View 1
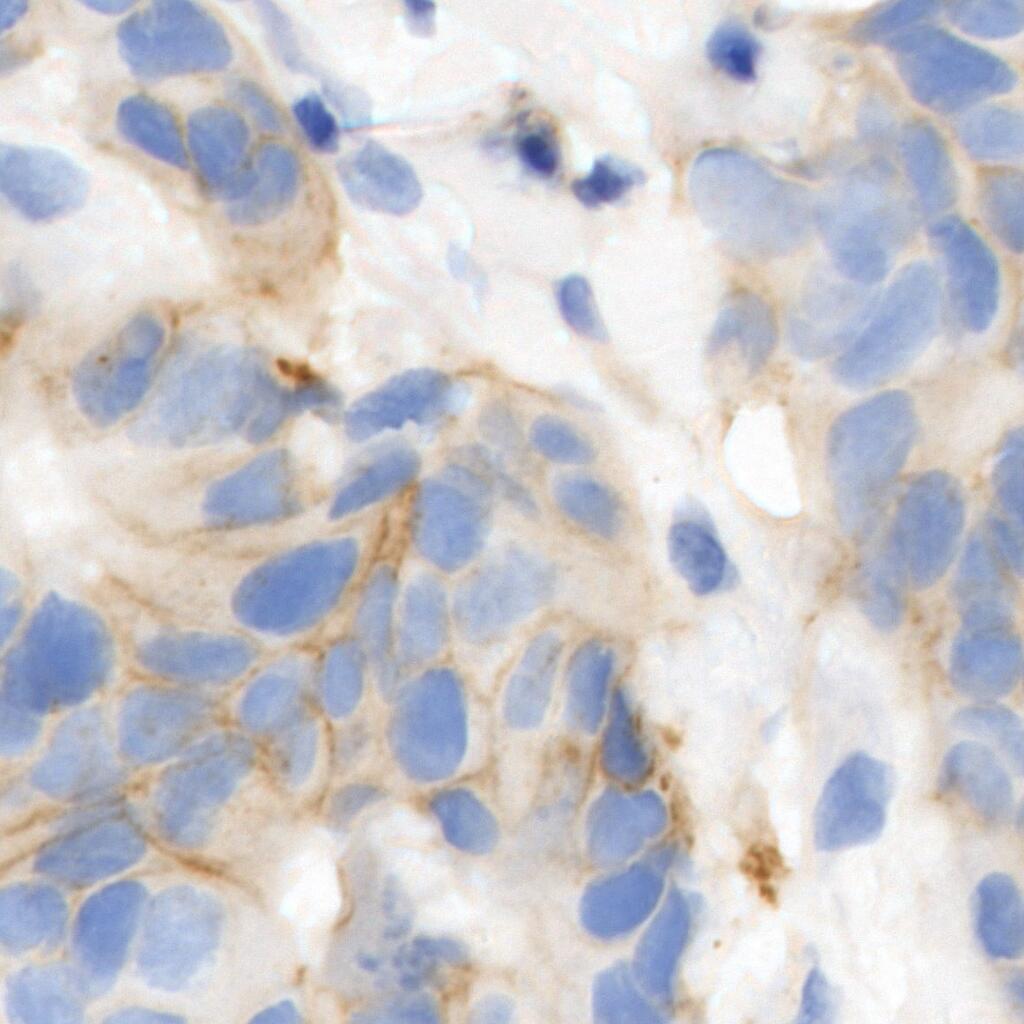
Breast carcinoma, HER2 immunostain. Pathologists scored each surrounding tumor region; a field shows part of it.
The region is negative for HER2 by immunohistochemistry (score 1+).
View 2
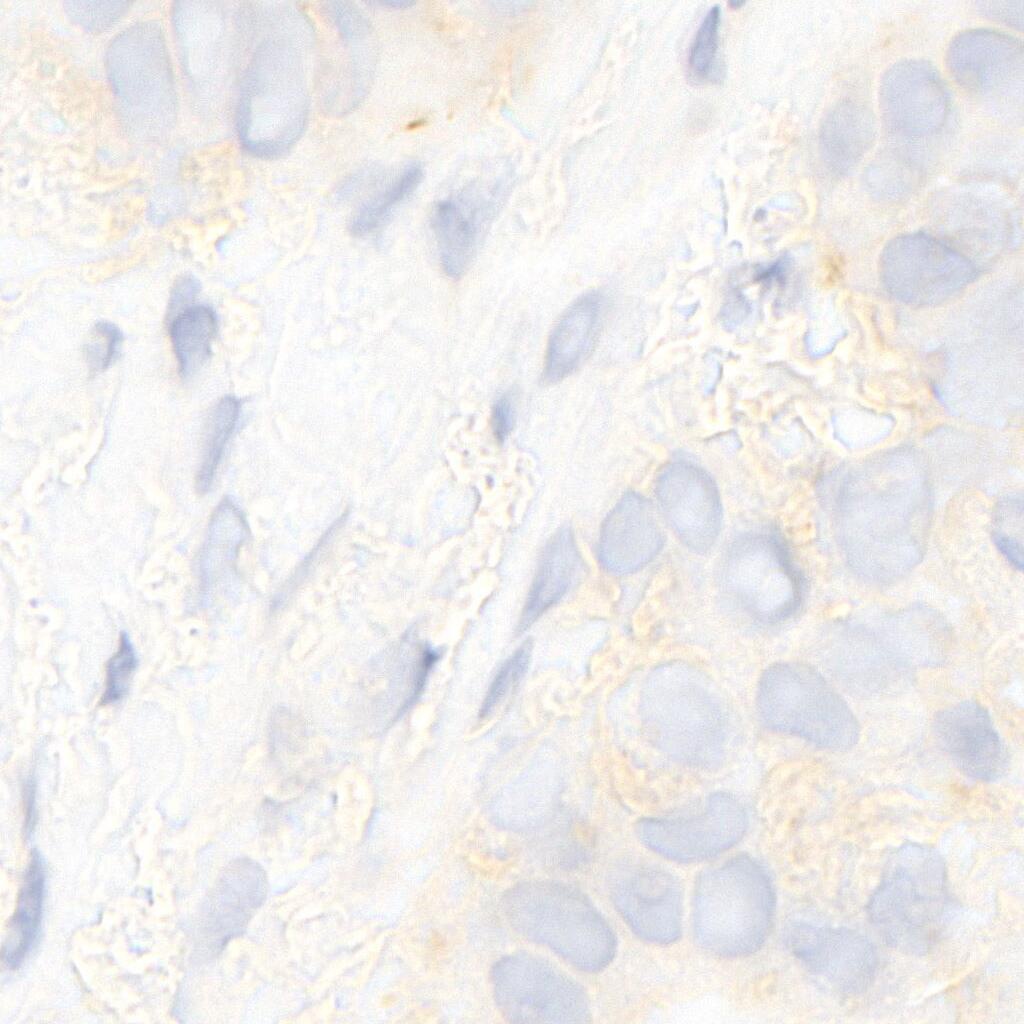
Region's HER2 IHC score: 0, negative.